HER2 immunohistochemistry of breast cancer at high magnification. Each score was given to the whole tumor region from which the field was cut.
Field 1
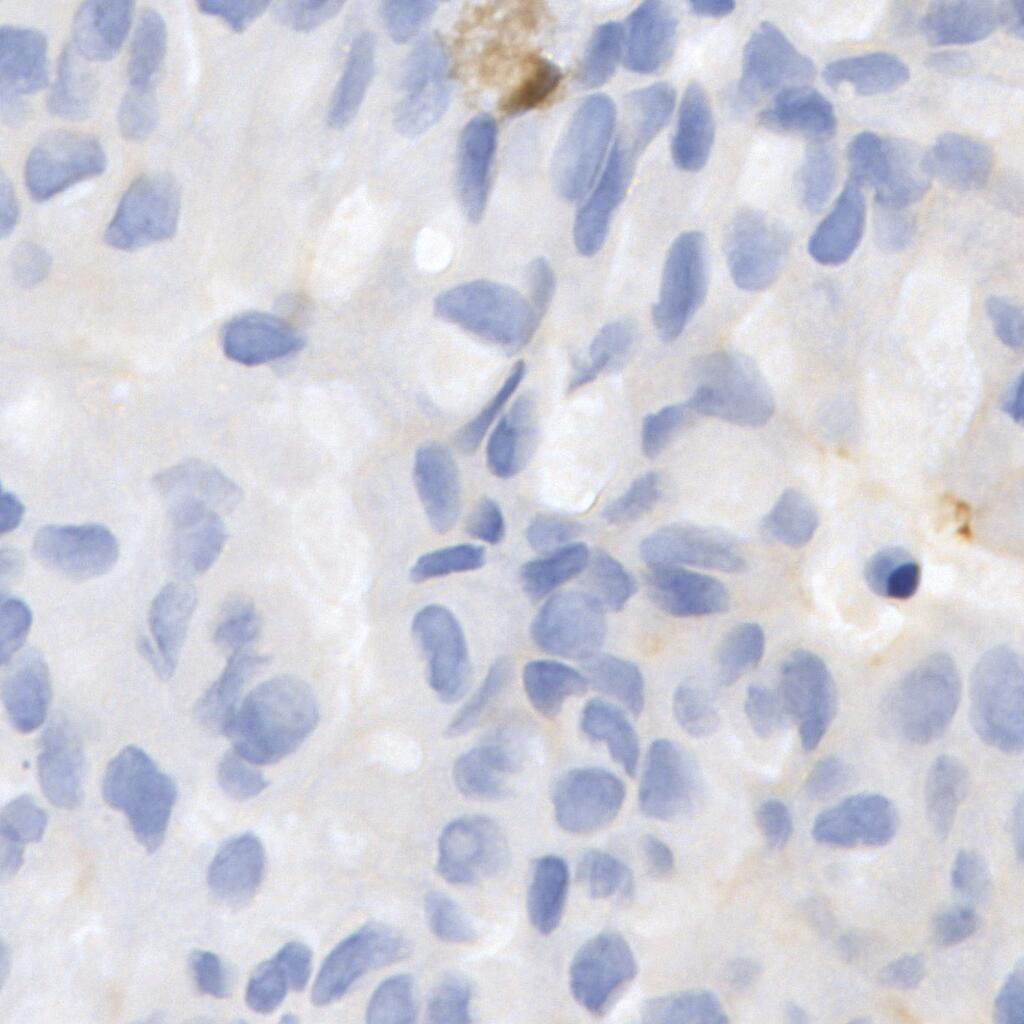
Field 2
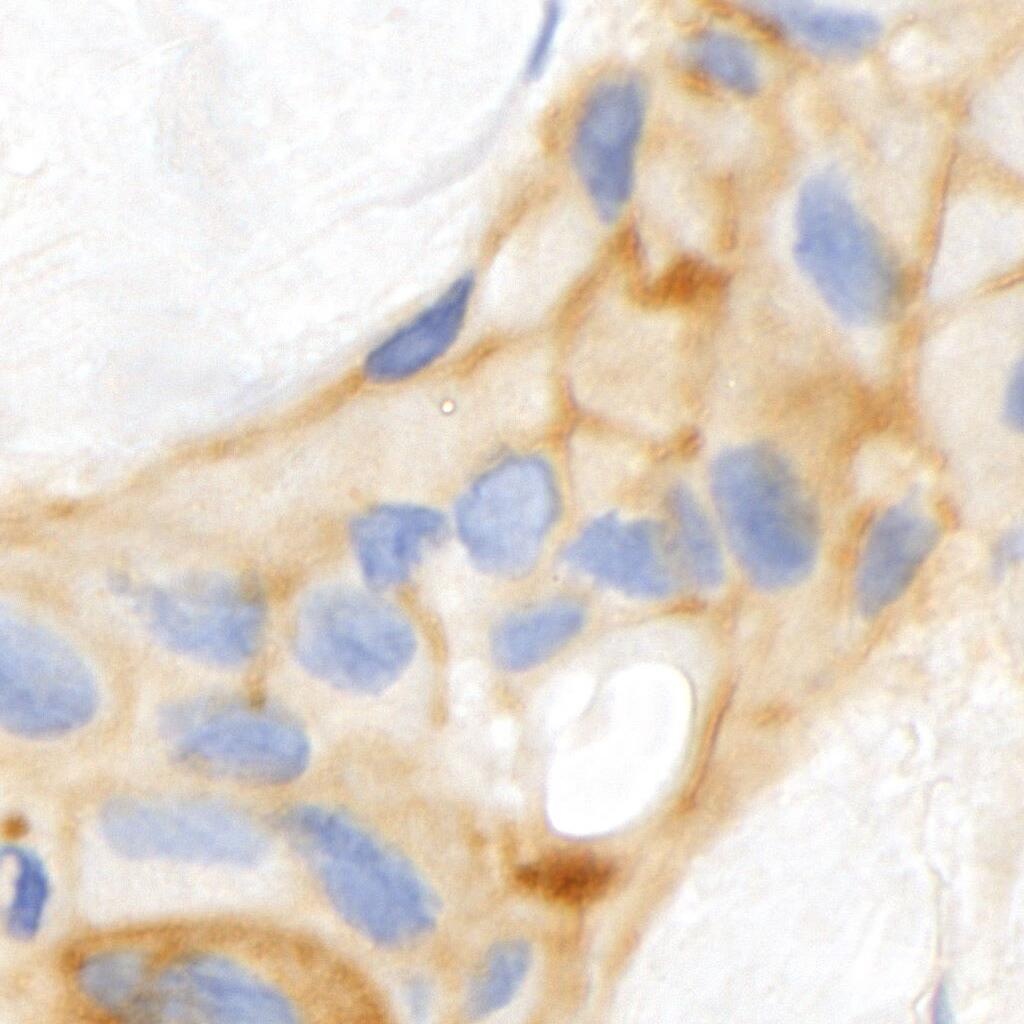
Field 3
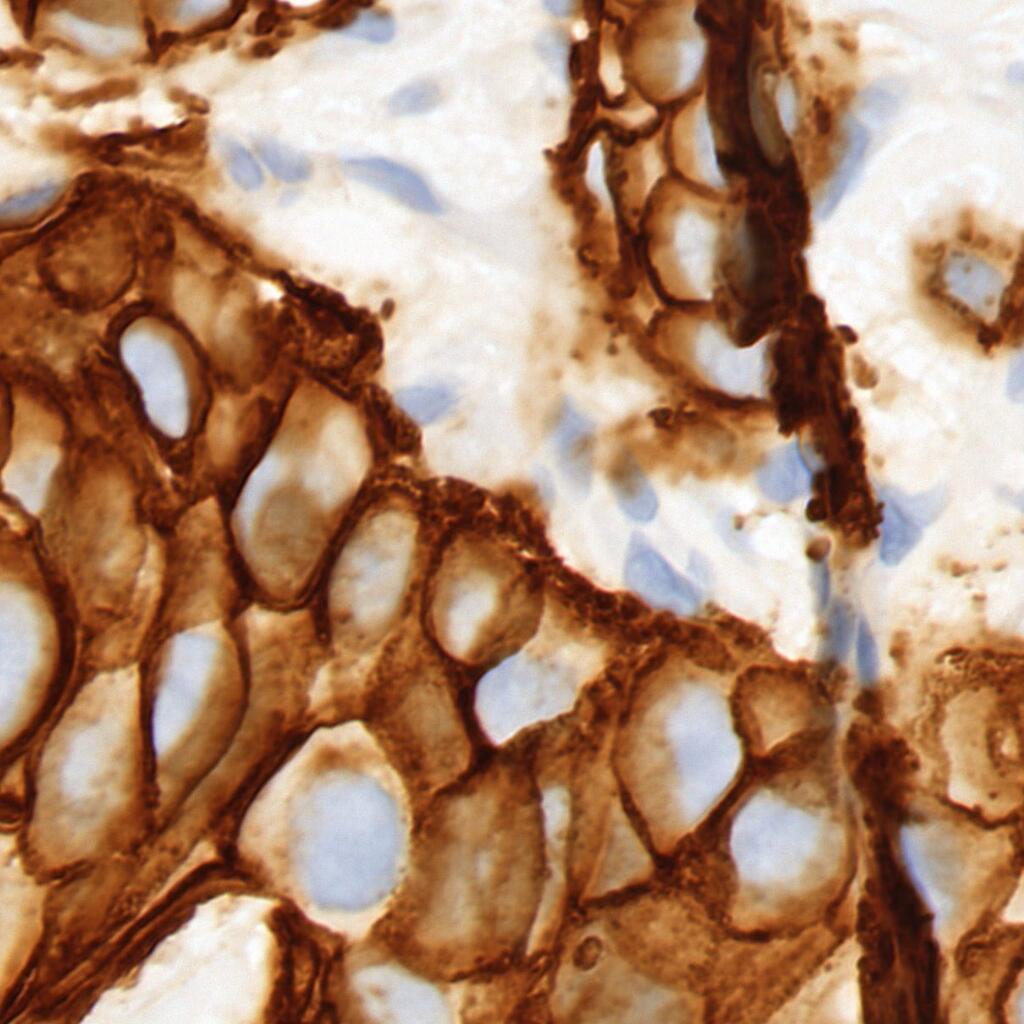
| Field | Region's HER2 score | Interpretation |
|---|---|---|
| 1 | 0 | negative |
| 2 | 2+ | equivocal |
| 3 | 3+ | positive |